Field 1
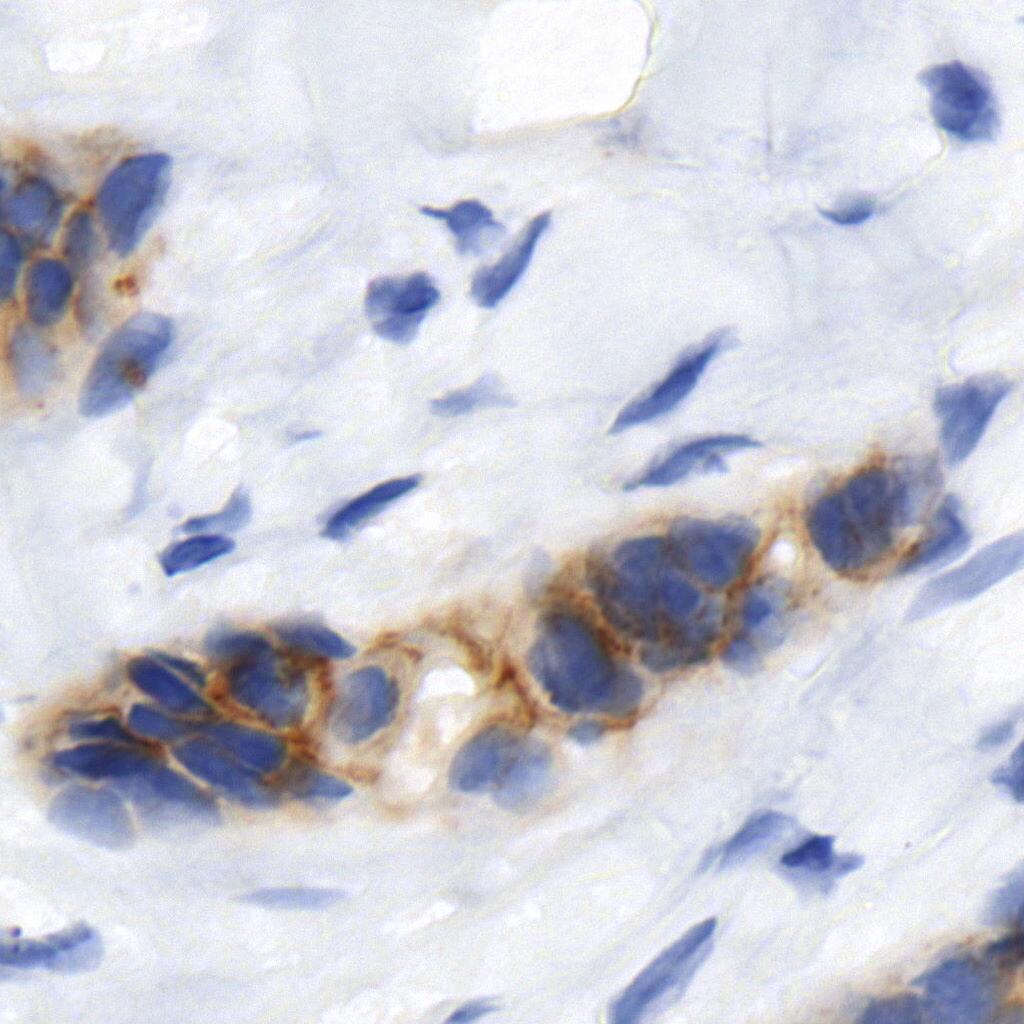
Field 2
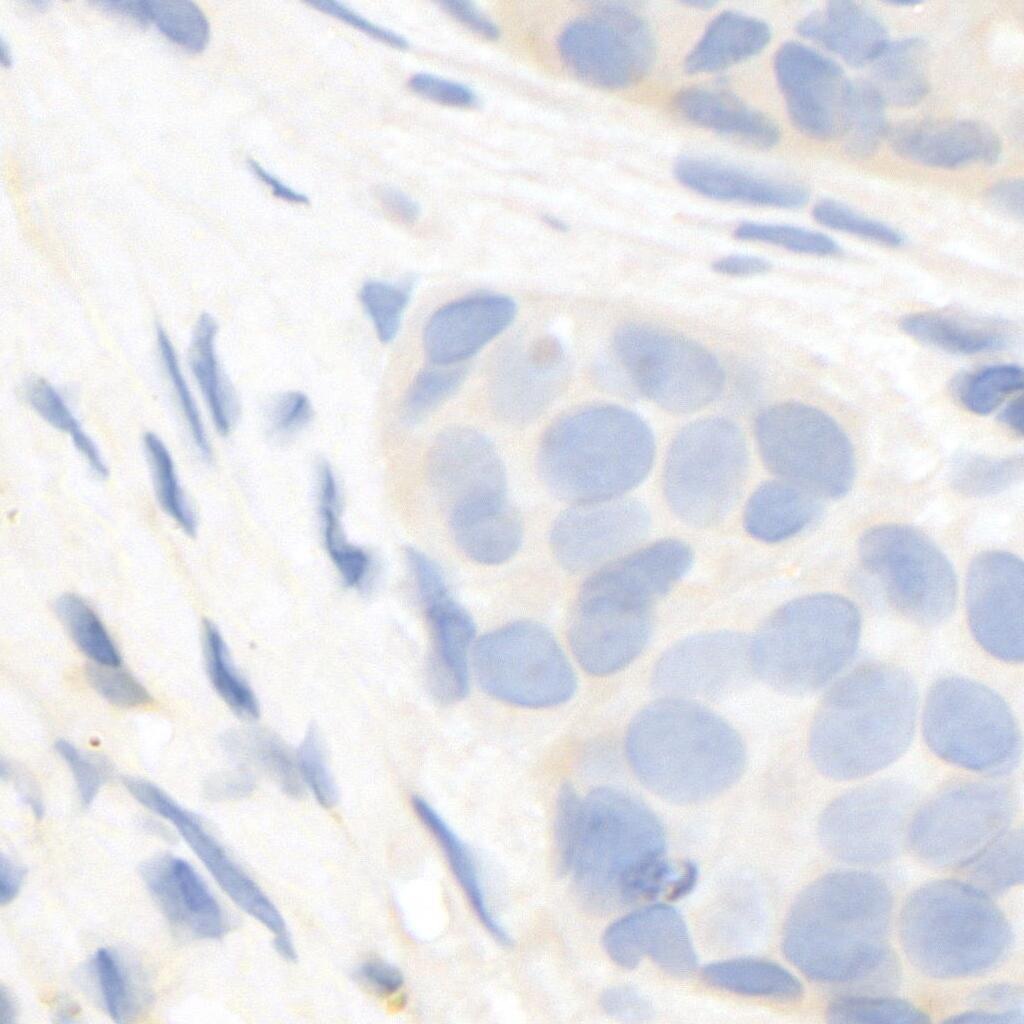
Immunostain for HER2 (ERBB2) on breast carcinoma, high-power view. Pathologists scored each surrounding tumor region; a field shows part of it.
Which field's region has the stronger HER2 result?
The region of Field 1 (1+) scores higher than the region of Field 2 (0).
Field 1: negative.
Field 2: negative.